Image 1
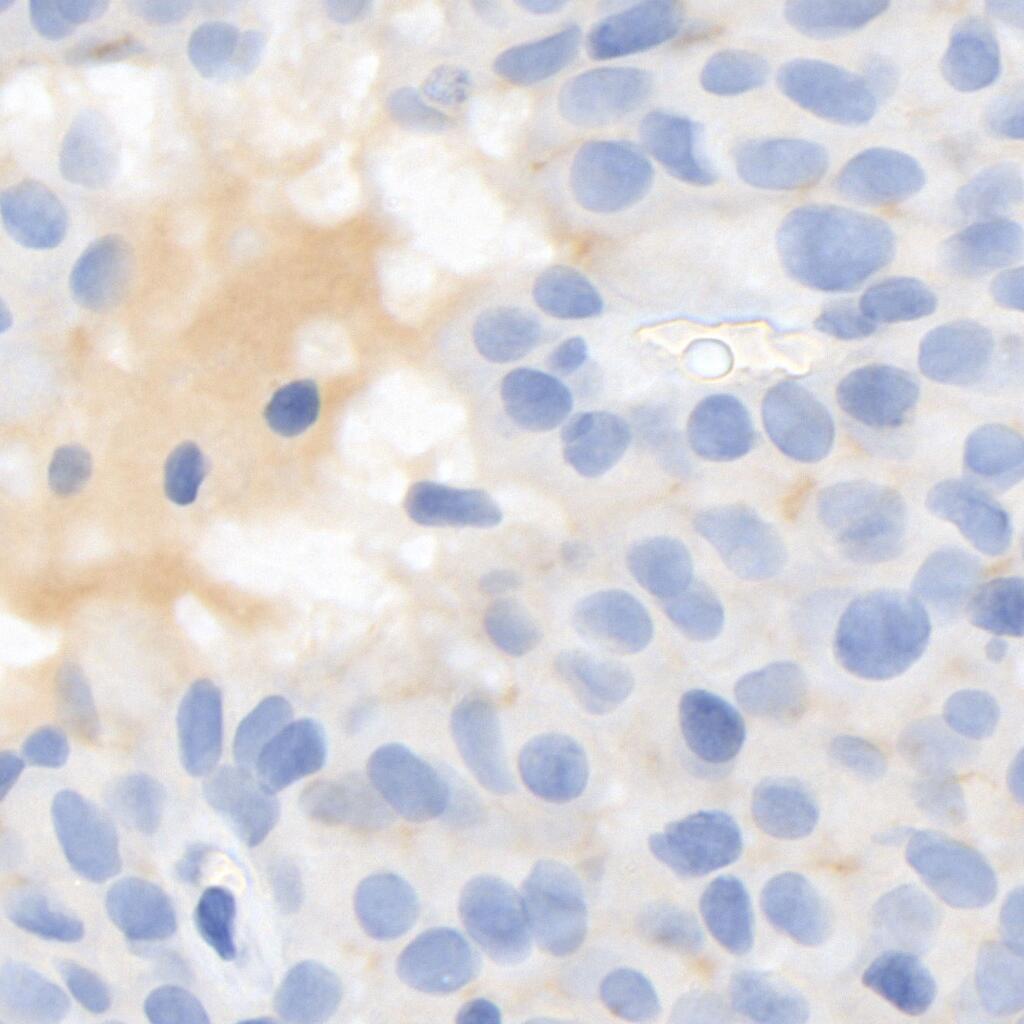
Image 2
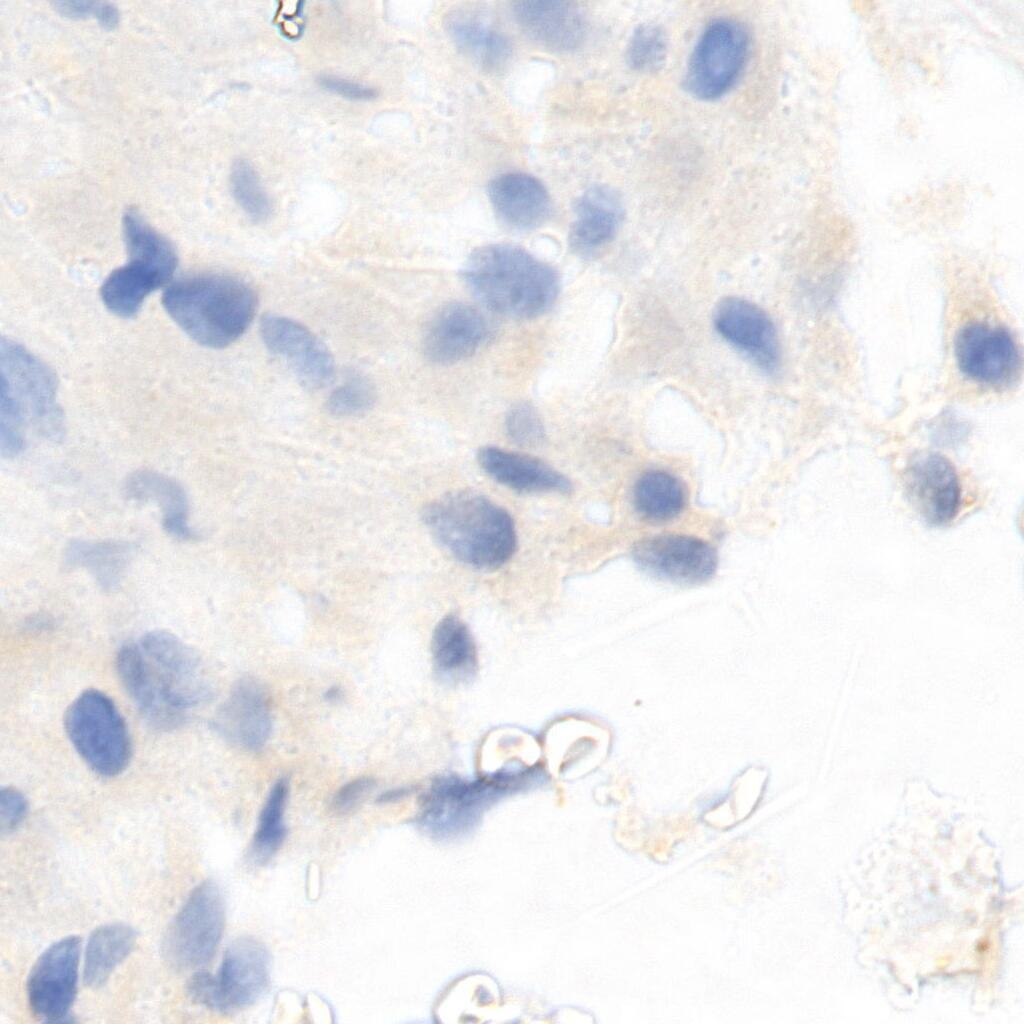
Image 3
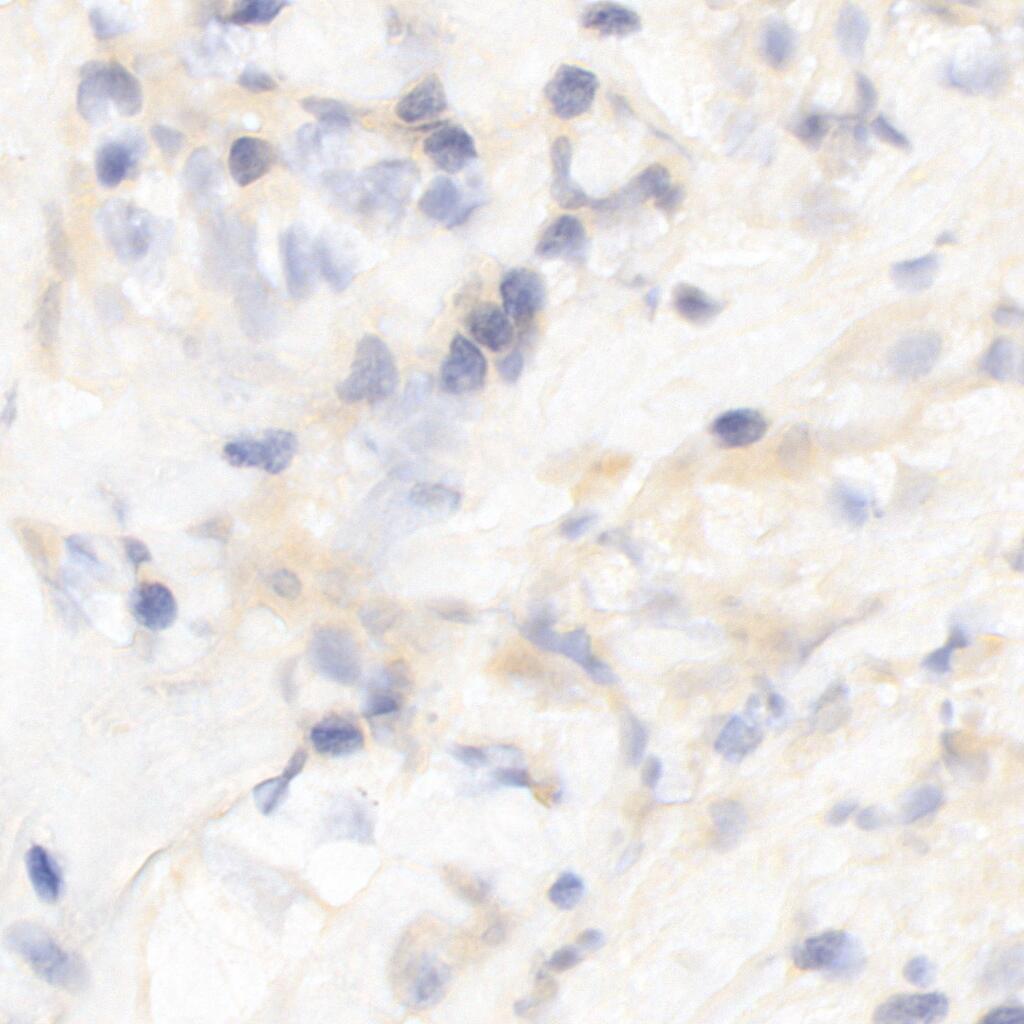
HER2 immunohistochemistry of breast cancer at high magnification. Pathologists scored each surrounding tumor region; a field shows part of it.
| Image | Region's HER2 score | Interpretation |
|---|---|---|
| 1 | 0 | negative |
| 2 | 0 | negative |
| 3 | 0 | negative |